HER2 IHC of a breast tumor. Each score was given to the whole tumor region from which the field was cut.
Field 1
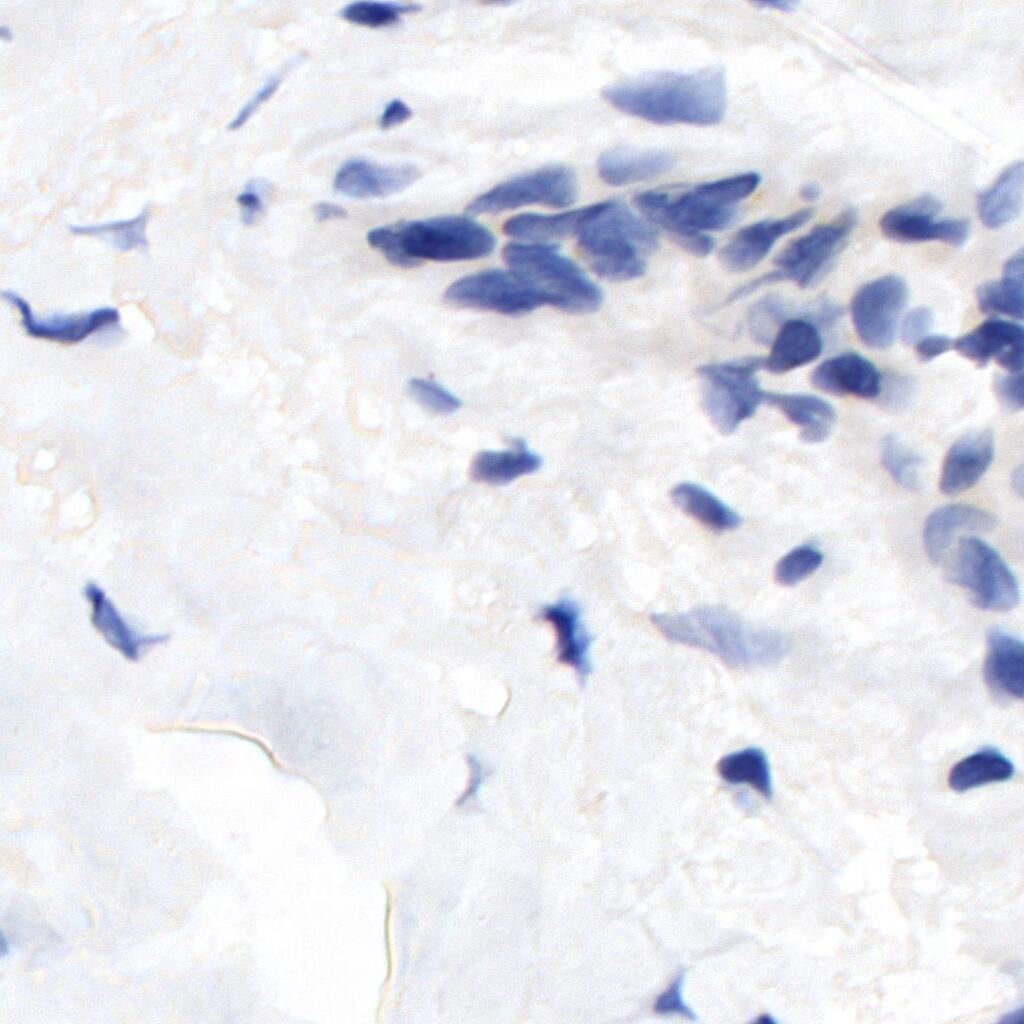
HER2 score of the region: 0
Interpretation: negative
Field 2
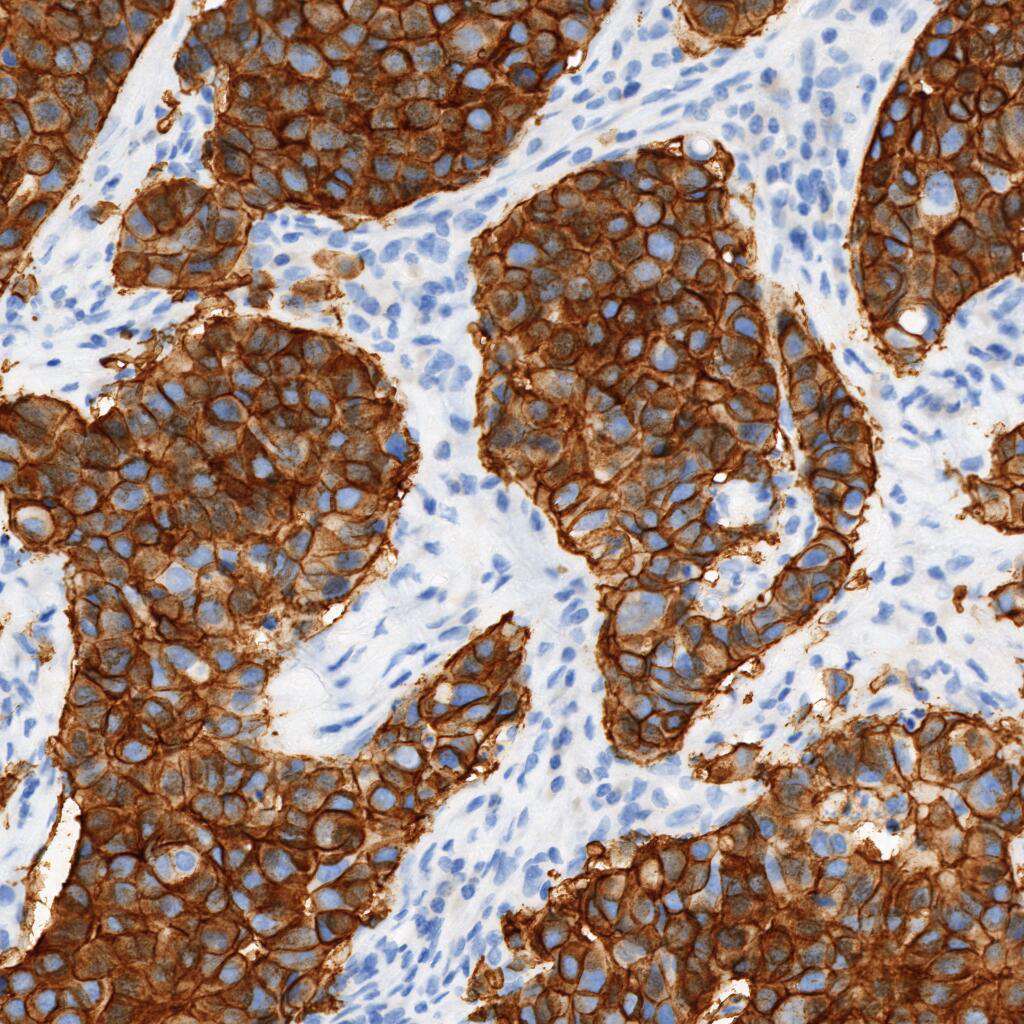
HER2 score of the region: 3+
Interpretation: positive